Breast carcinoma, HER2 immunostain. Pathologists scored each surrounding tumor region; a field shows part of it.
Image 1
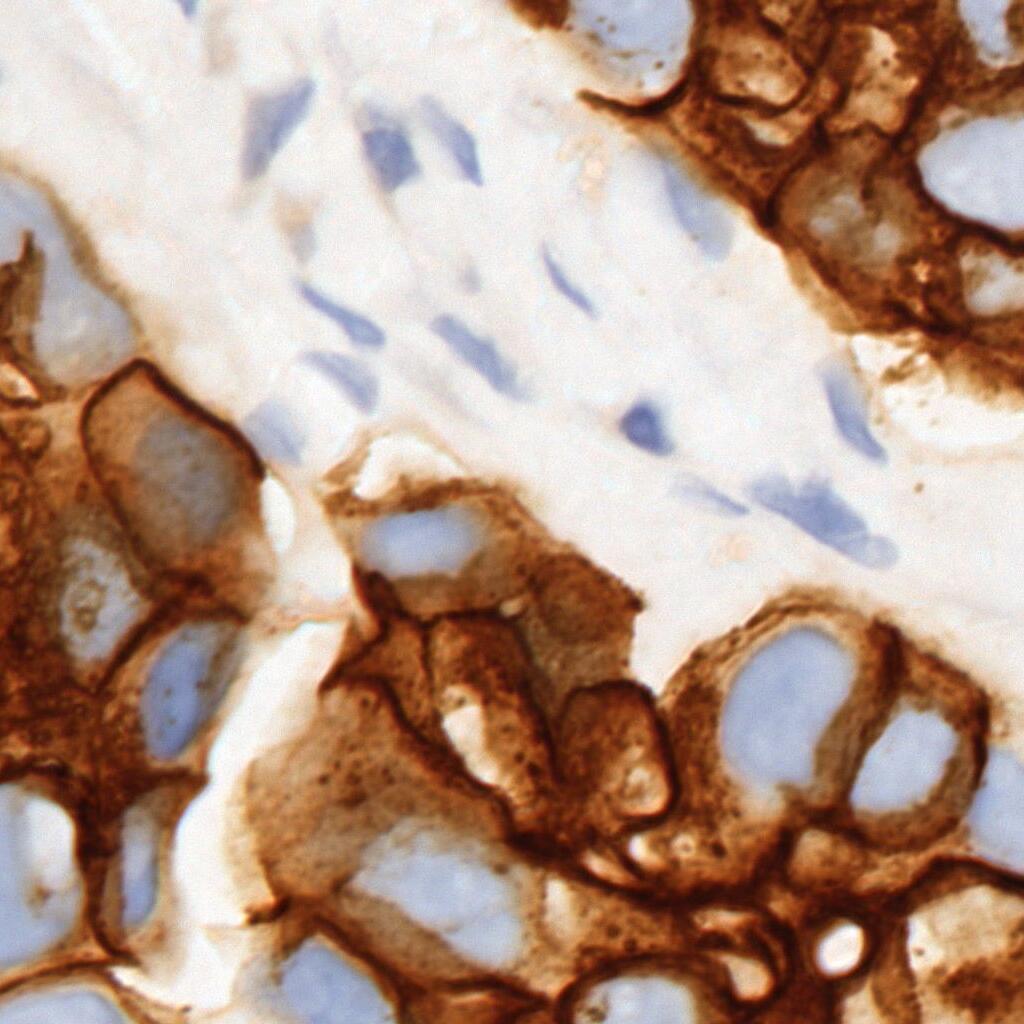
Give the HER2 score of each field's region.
HER2 score of the region: 3+ (positive).
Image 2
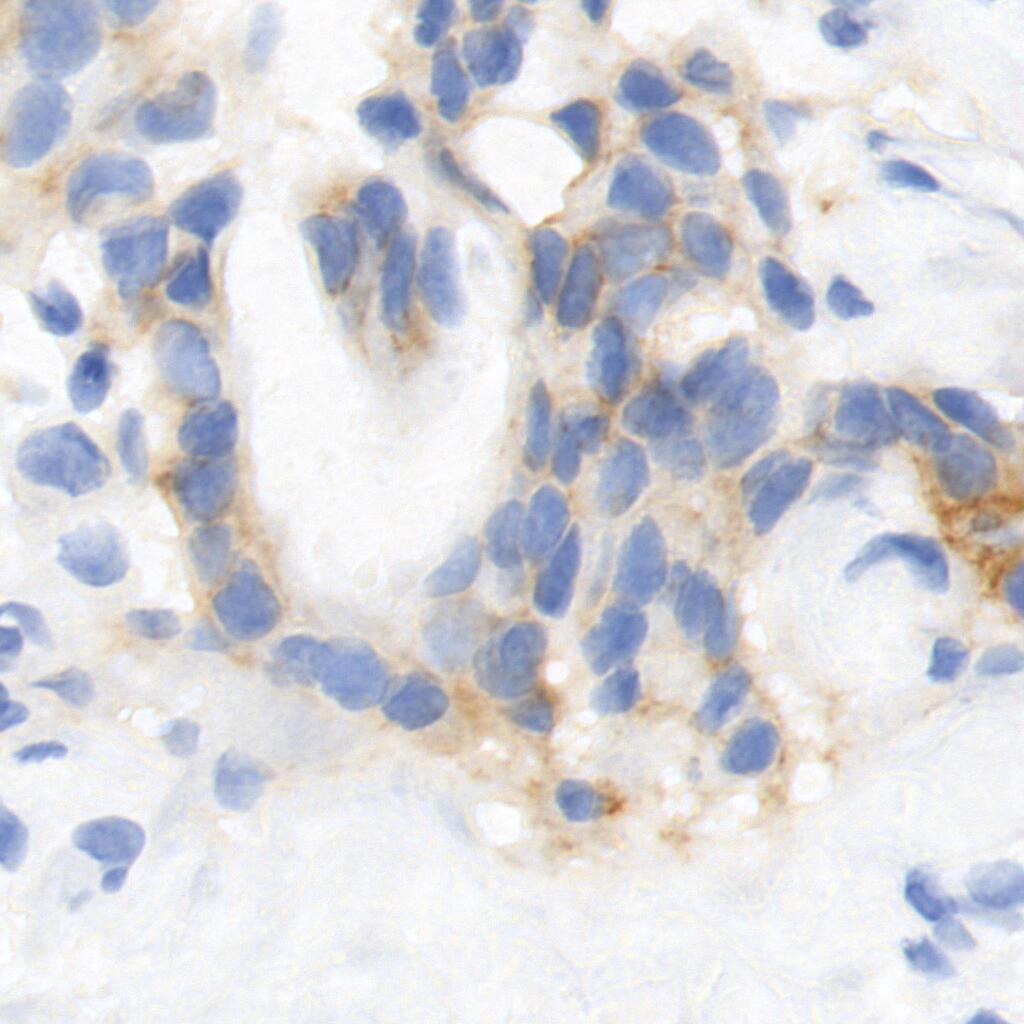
The region scores 1+, a score defined as faint or weak, incomplete membrane staining. The result is negative.
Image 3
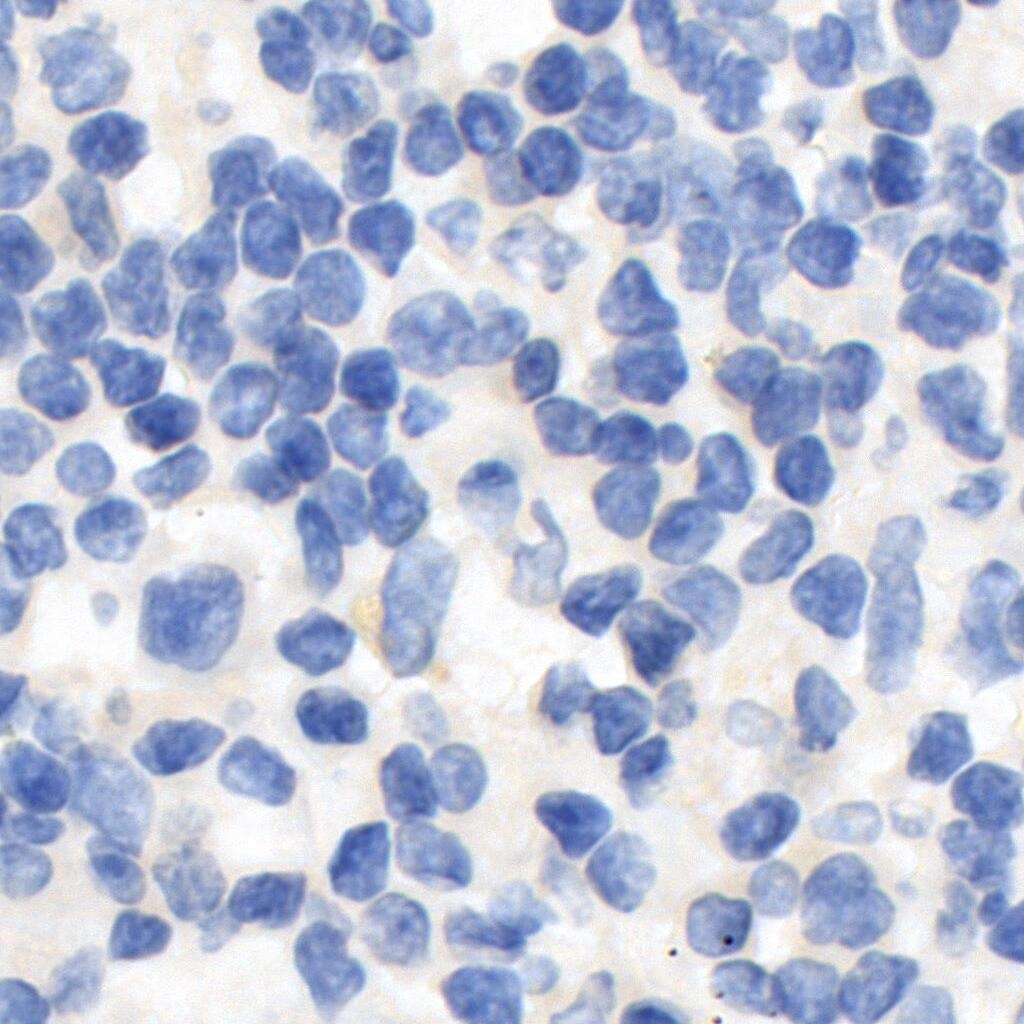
The region is negative for HER2 by immunohistochemistry (score 0).
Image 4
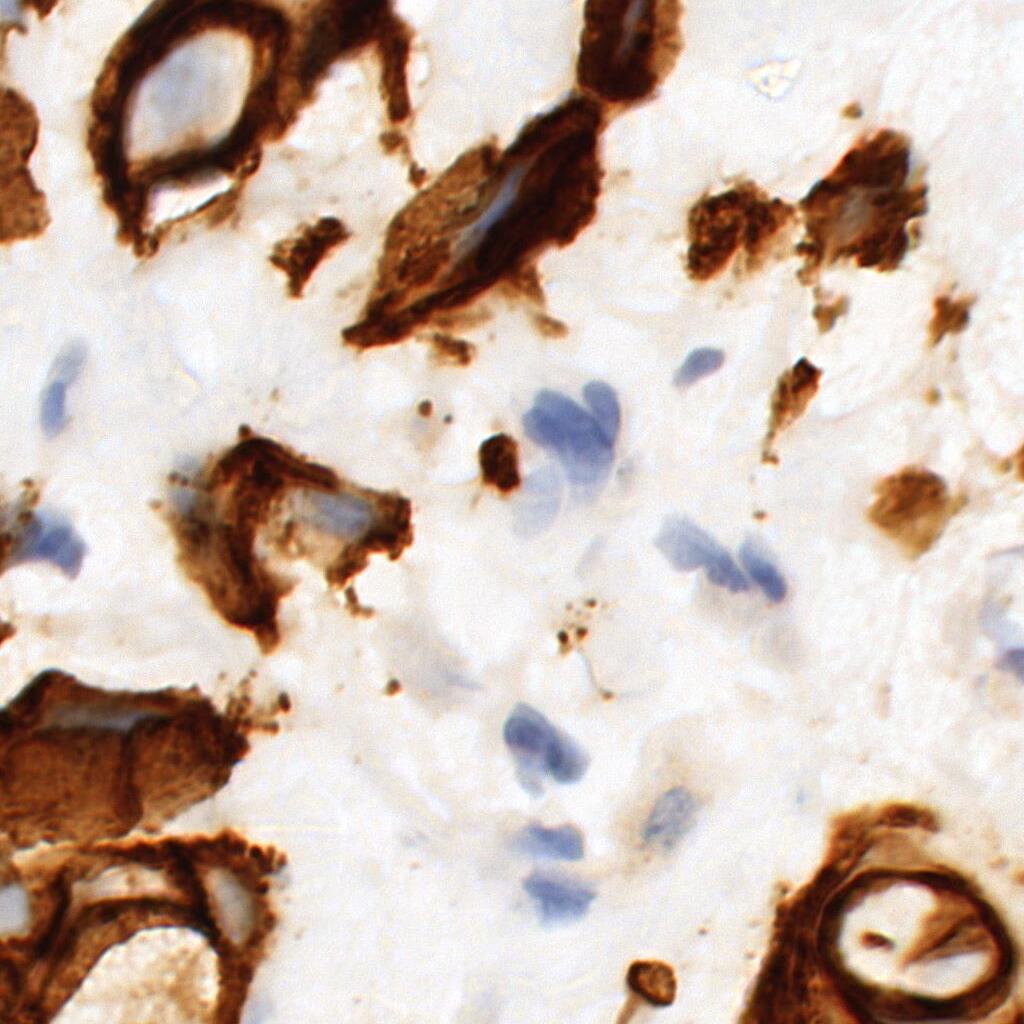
The region is positive for HER2 by immunohistochemistry (score 3+).